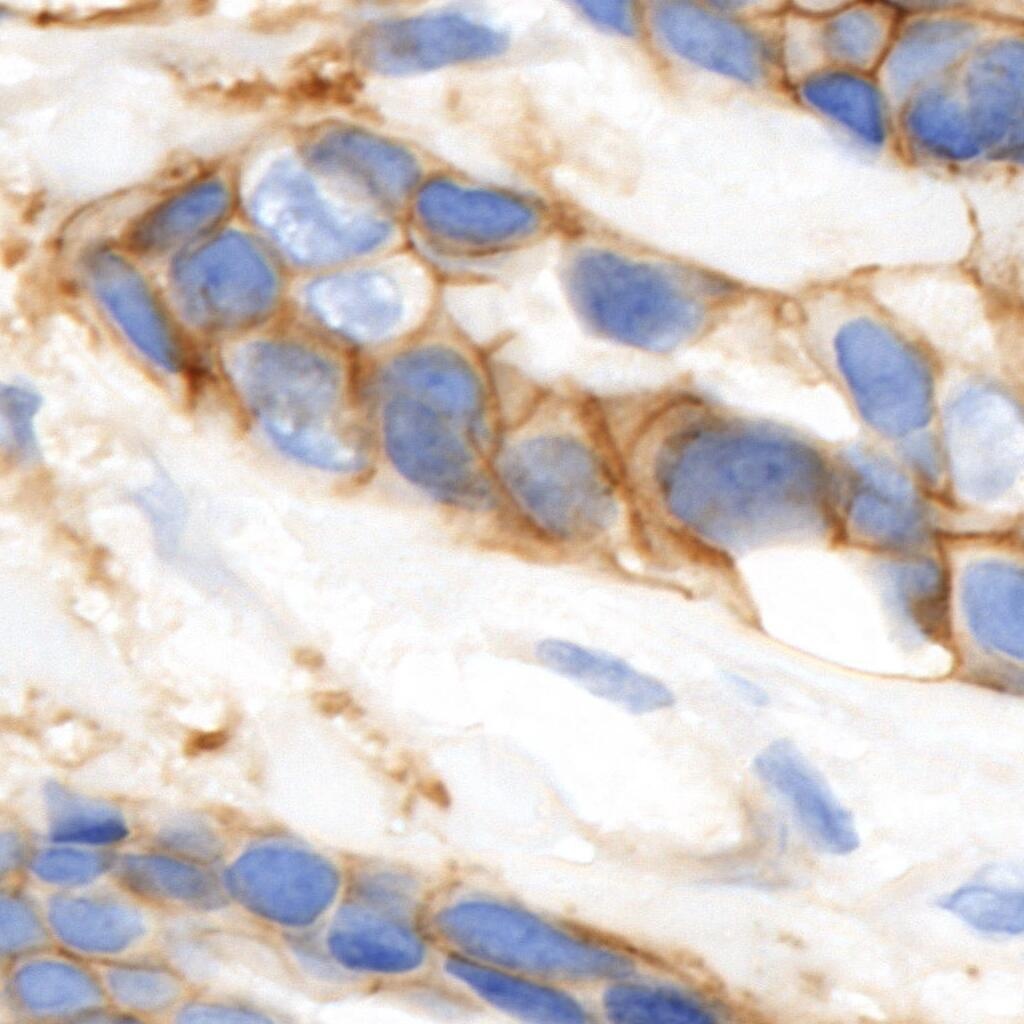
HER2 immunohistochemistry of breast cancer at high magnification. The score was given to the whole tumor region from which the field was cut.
IHC score of the tumor region: 2+
Interpretation: equivocal